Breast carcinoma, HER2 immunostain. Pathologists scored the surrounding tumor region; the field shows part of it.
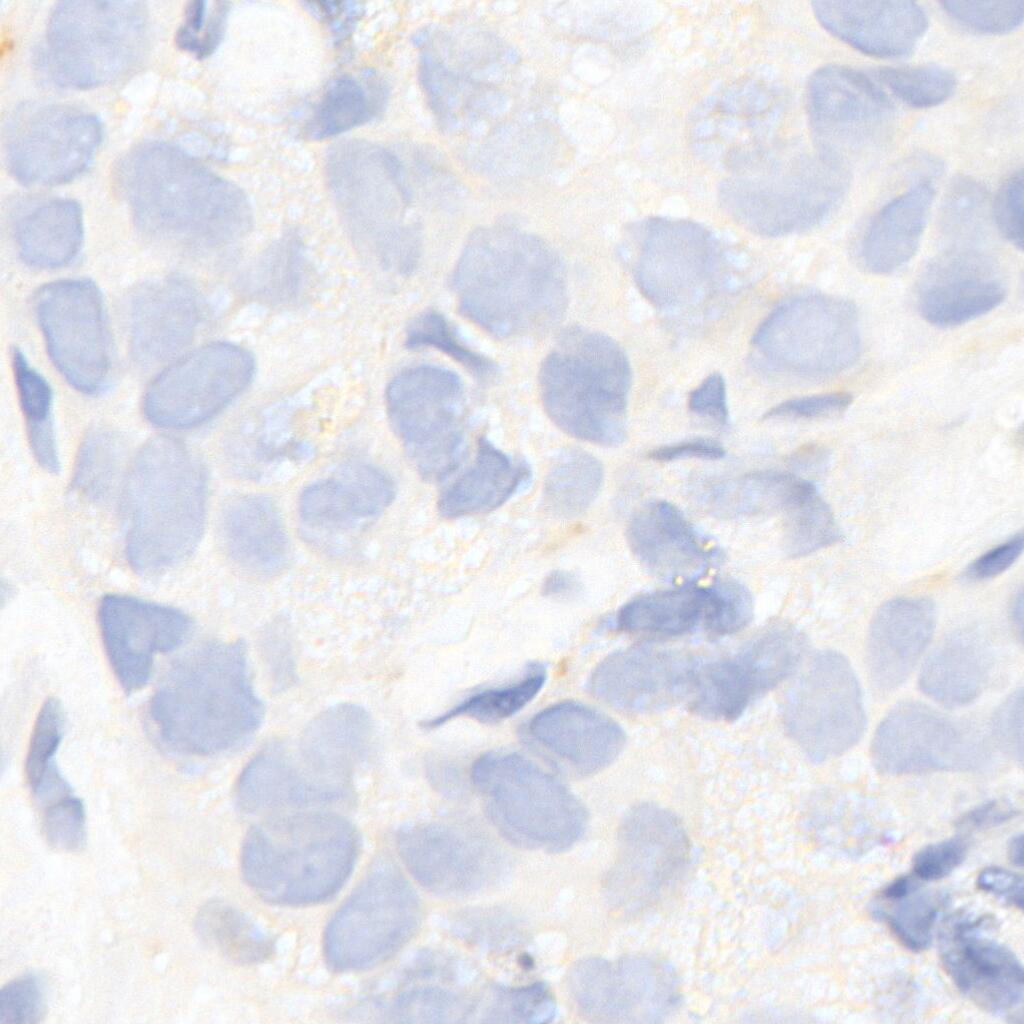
IHC score of the tumor region: 0
Interpretation: negative